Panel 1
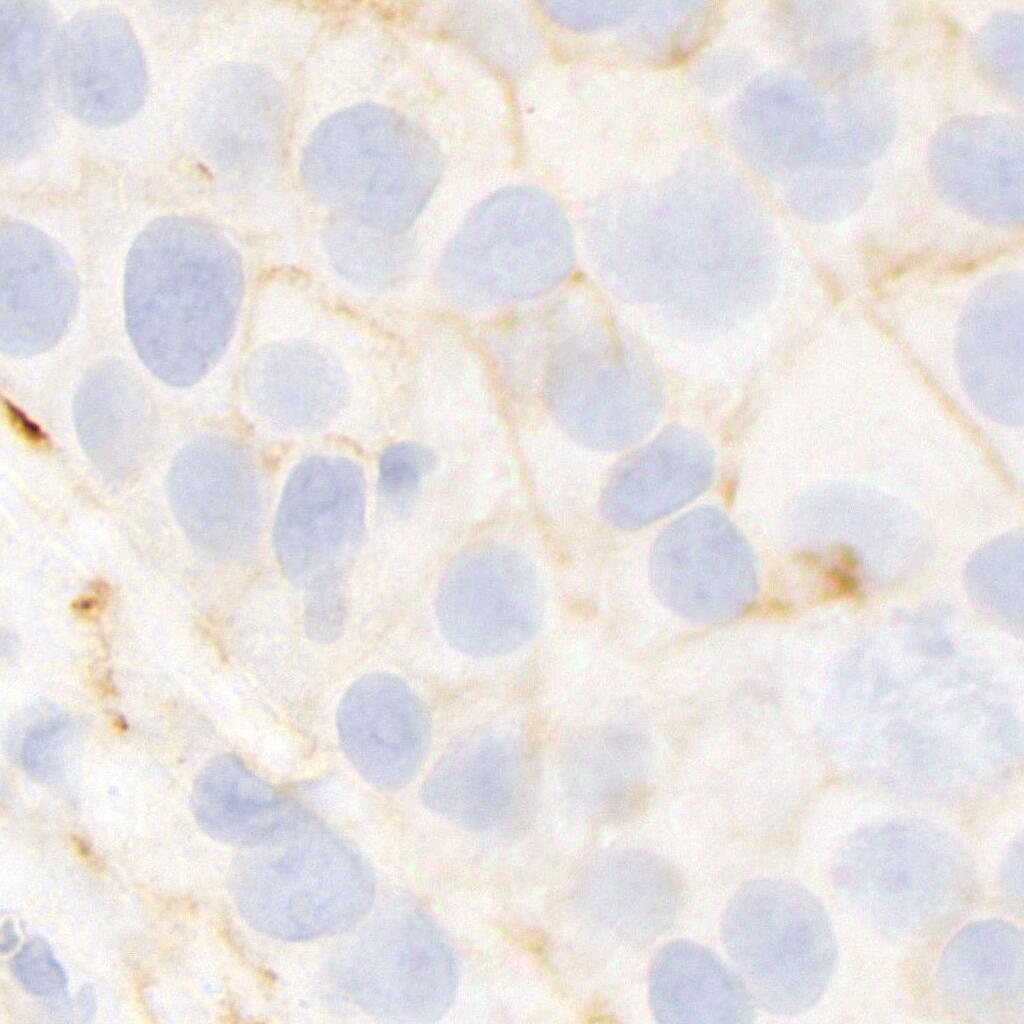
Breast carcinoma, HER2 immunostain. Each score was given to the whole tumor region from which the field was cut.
The region scores 1+, which is negative.
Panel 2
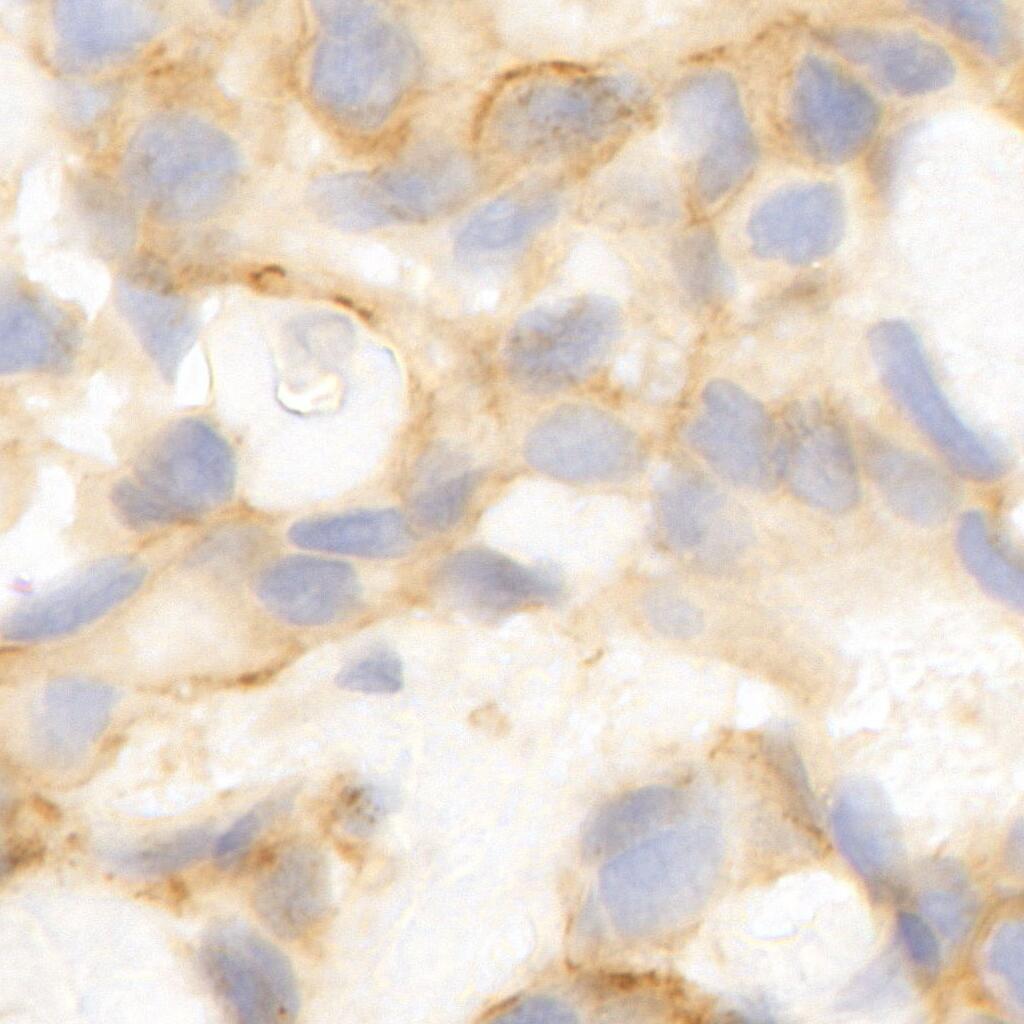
Region's HER2 IHC score: 1+, negative.